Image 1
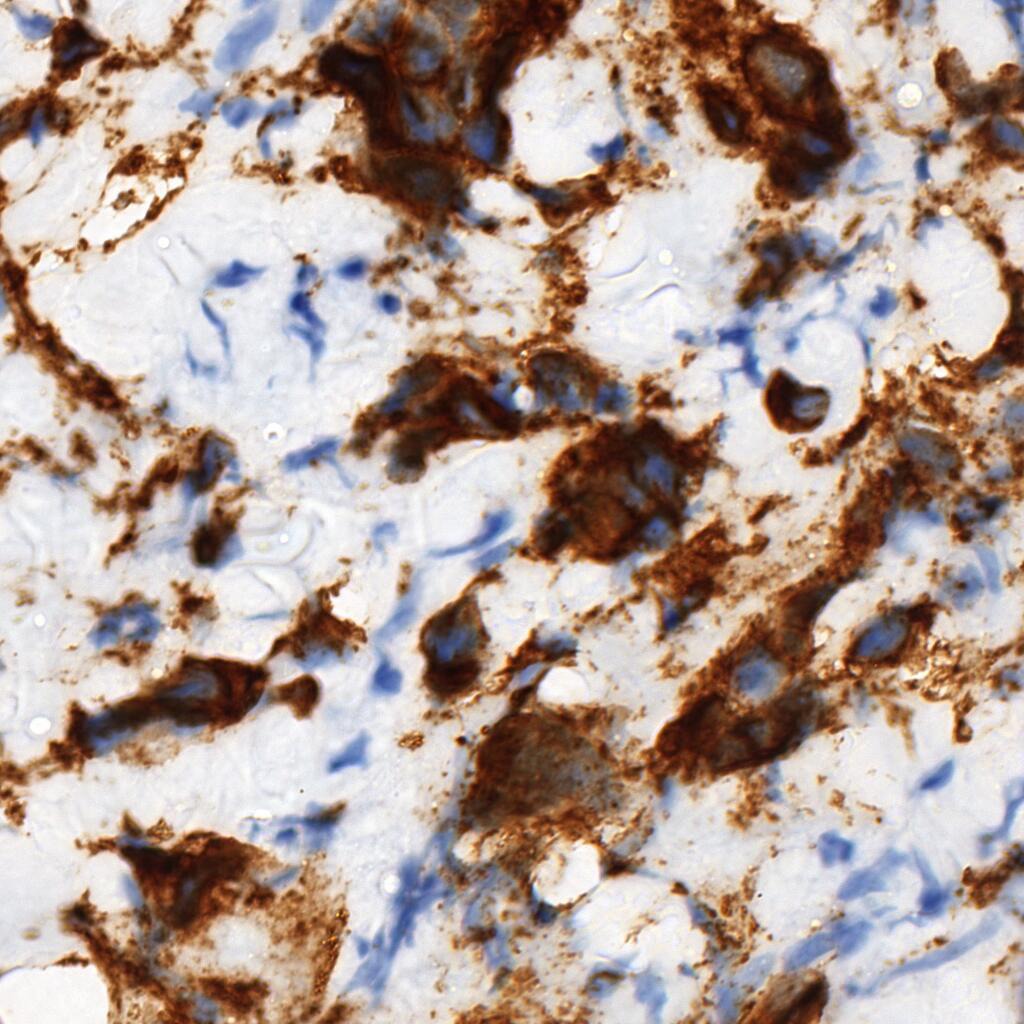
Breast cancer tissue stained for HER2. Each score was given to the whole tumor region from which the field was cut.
HER2 score of the region: 3+
Interpretation: positive
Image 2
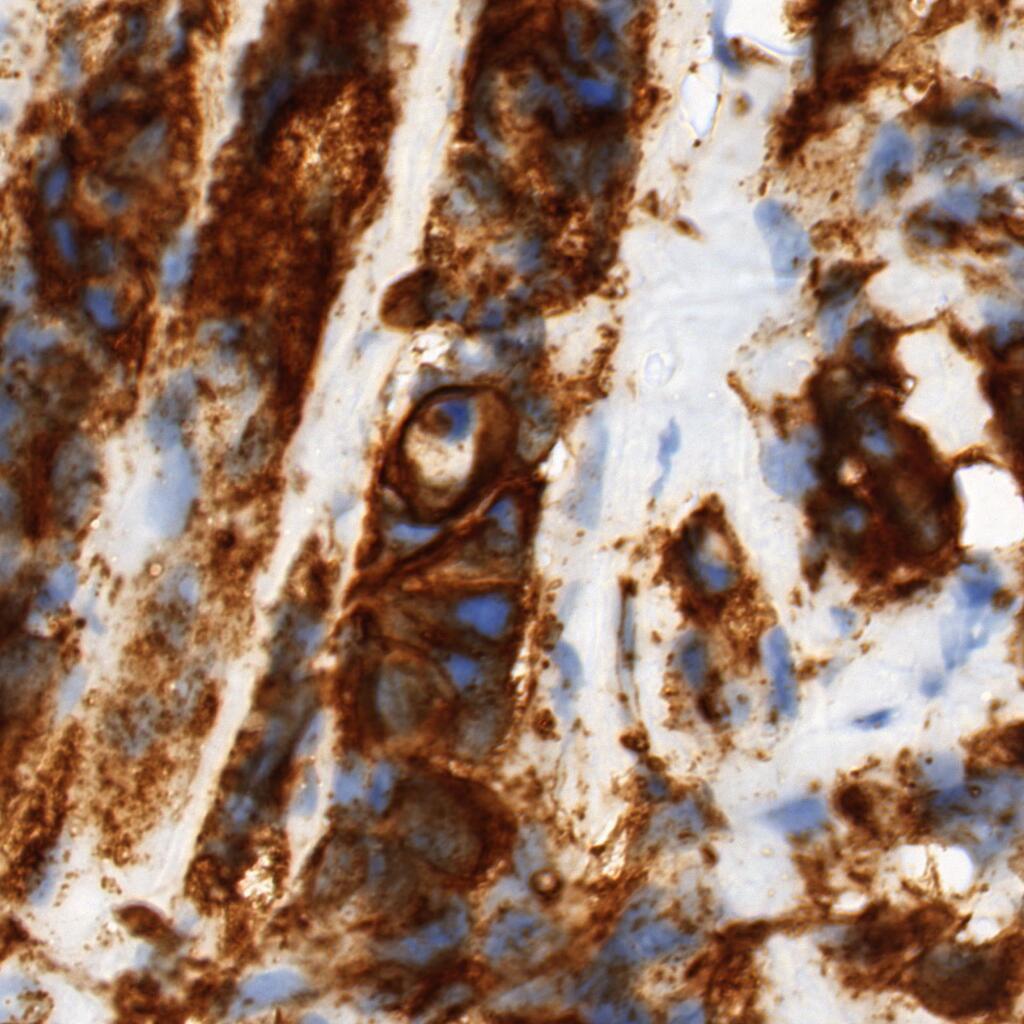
IHC score of the tumor region: 3+
Interpretation: positive
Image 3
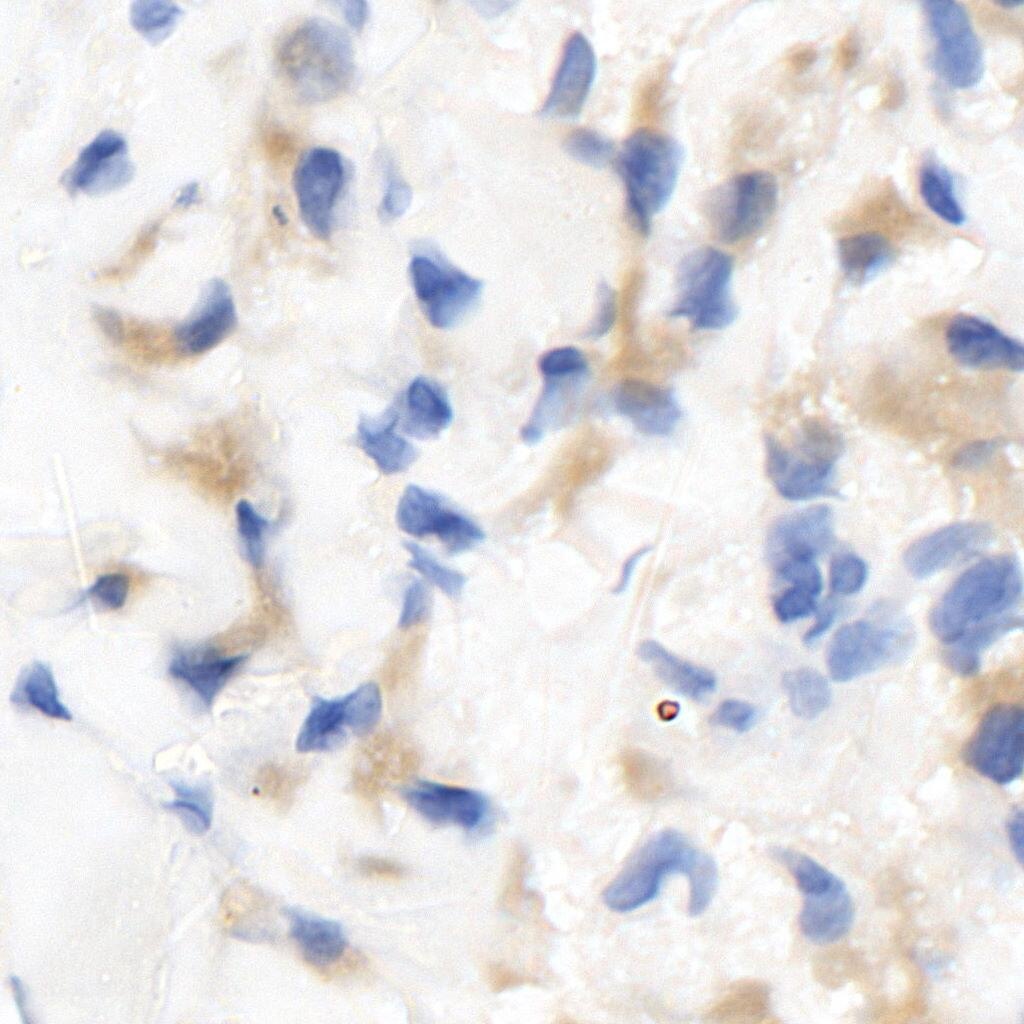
IHC score of the tumor region: 0
Interpretation: negative